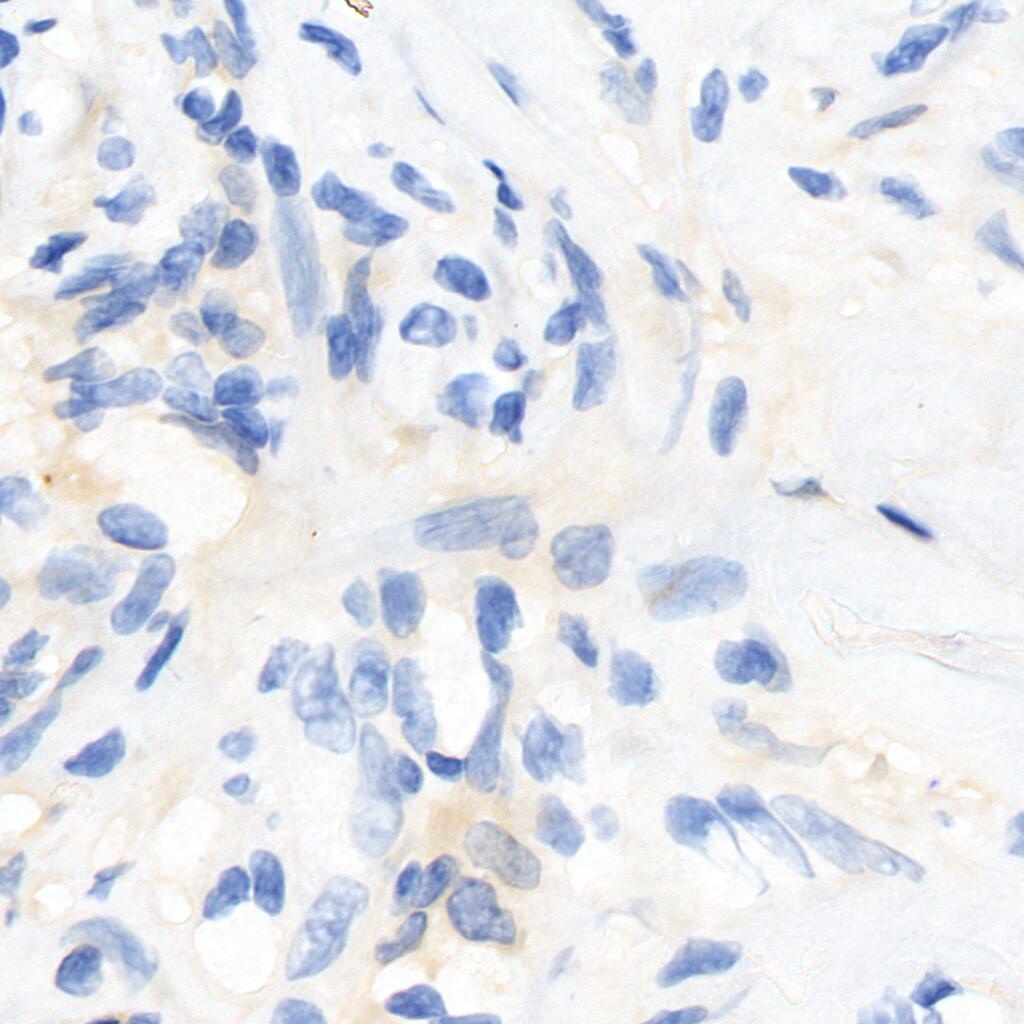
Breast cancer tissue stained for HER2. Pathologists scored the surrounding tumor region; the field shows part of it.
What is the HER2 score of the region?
IHC score of the tumor region: 0, negative.